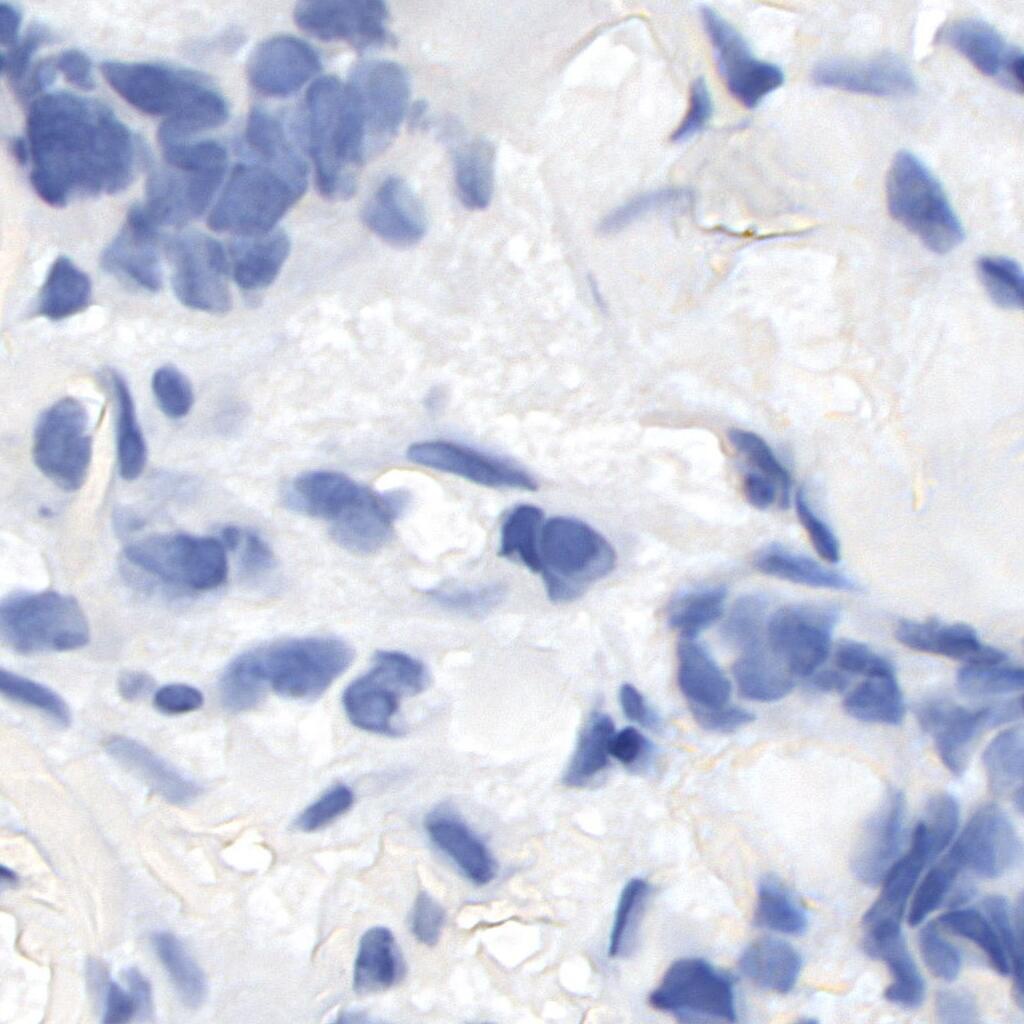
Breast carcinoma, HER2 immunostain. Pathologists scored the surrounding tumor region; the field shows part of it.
HER2 score of the region: 0
Interpretation: negative